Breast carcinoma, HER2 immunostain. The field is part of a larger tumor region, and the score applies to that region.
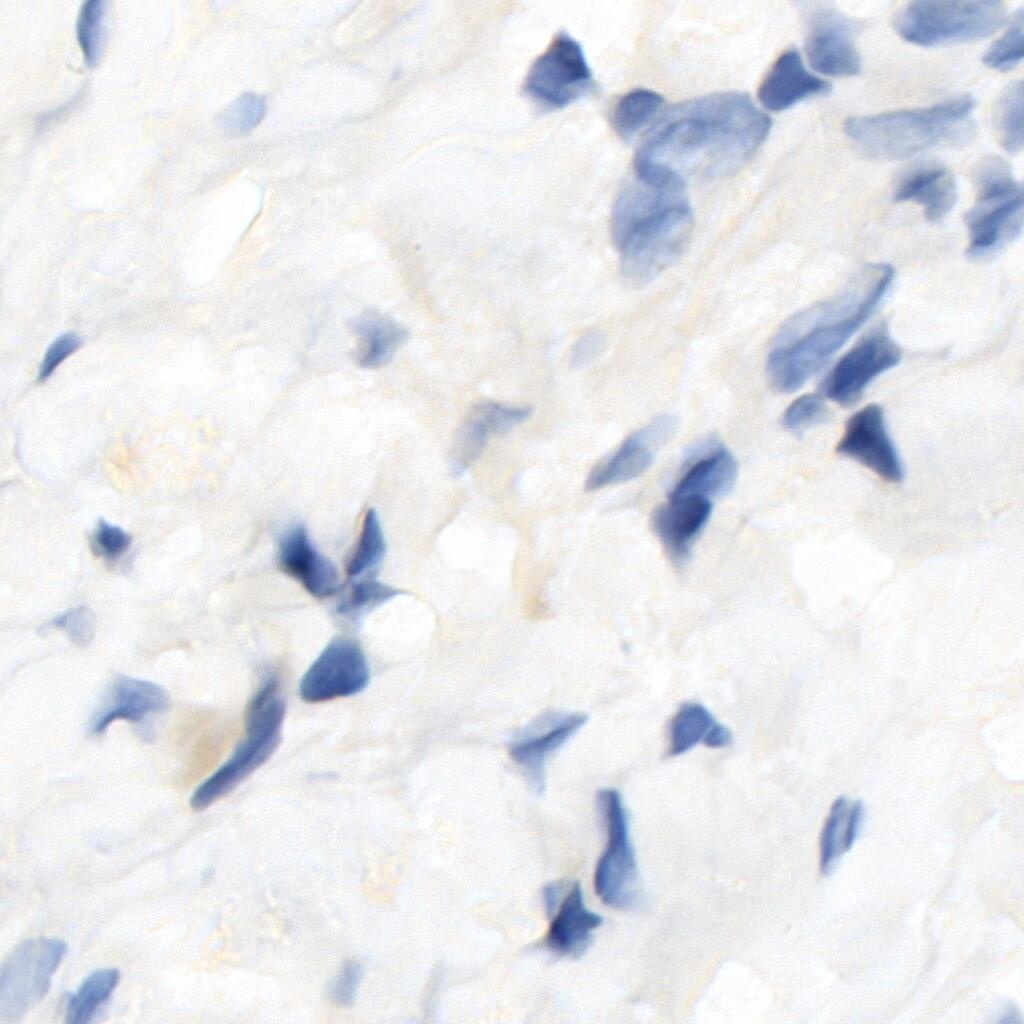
HER2 score of the region: 0
Interpretation: negative